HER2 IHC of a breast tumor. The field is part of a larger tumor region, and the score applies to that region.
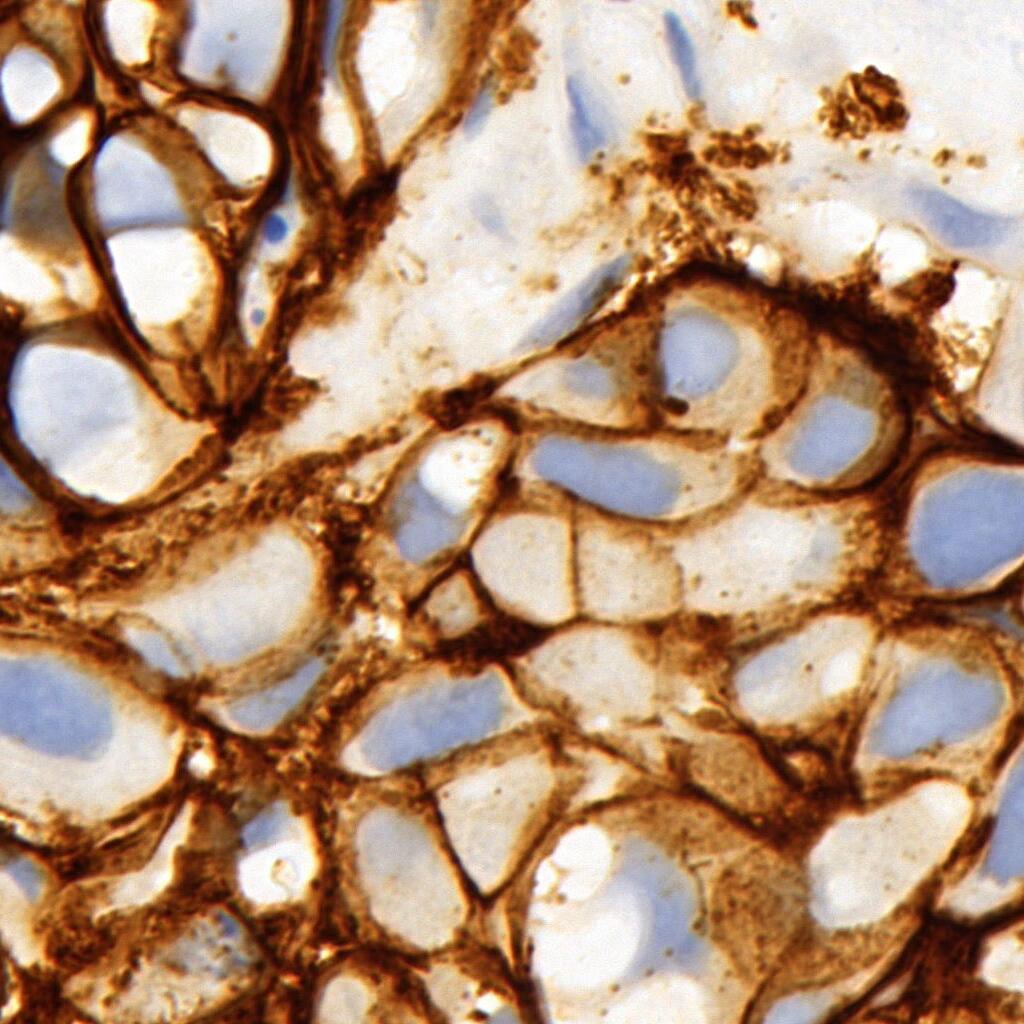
HER2 score of the region: 3+, positive. This score means strong, complete circumferential membrane staining in more than 10% of tumor cells. A patient's HER2 score is read over the whole tumor, not one field.